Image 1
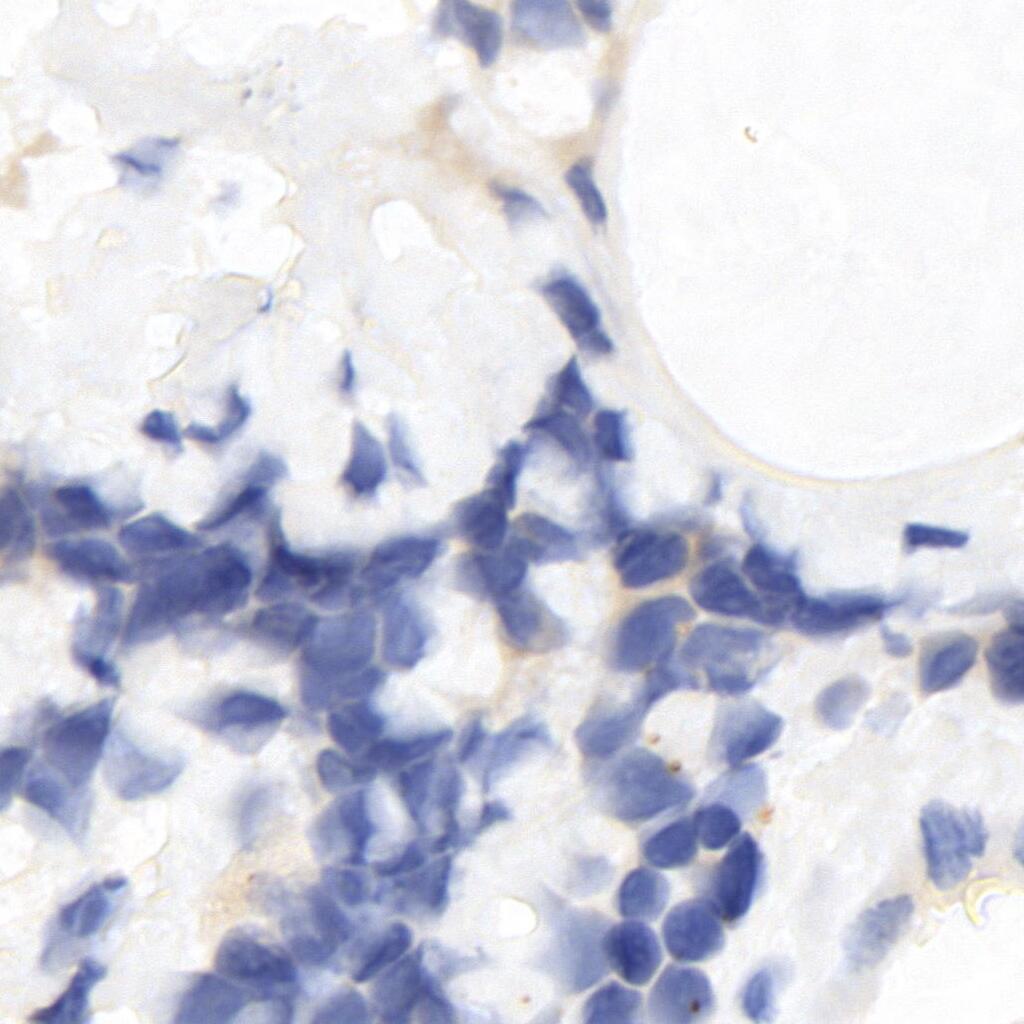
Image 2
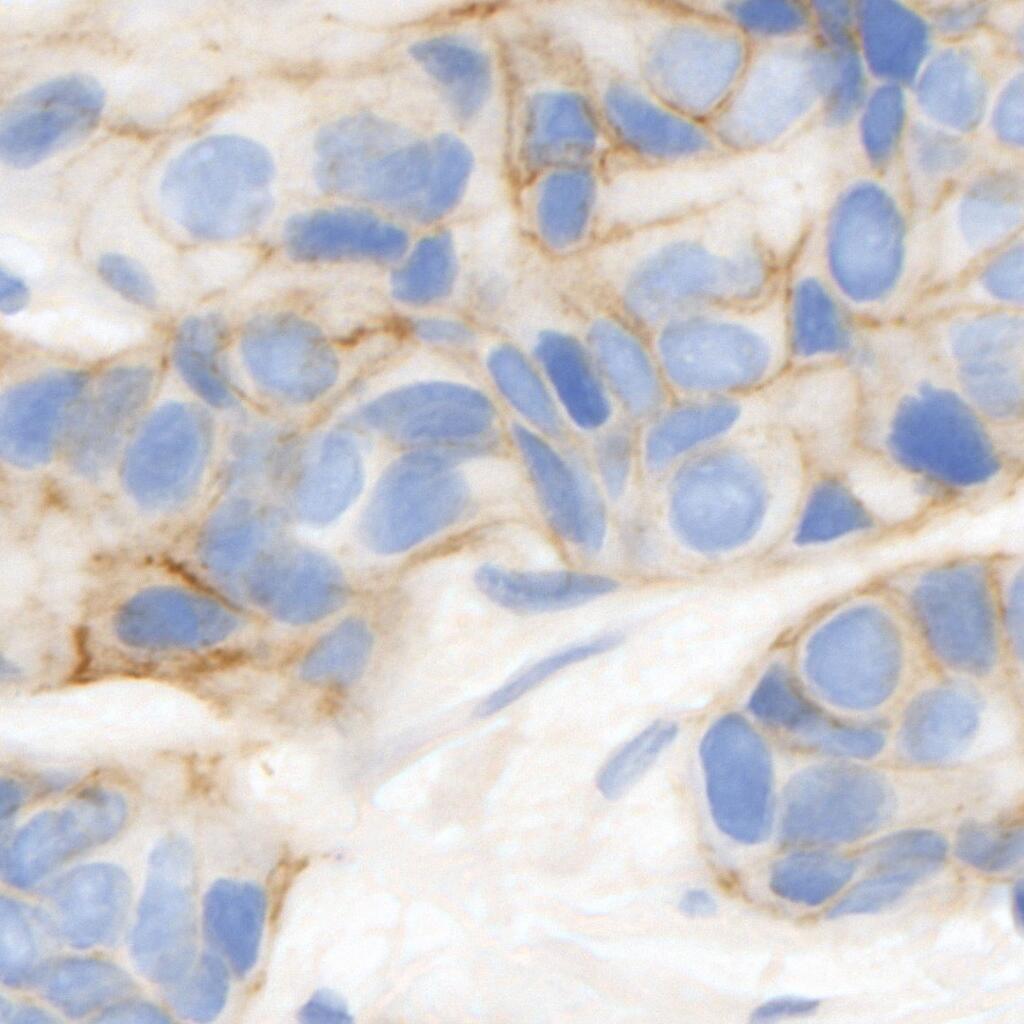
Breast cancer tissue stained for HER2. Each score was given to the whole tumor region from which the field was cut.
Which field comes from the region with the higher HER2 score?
The region of Image 2 (1+) scores higher than the region of Image 1 (0).
Image 1: negative.
Image 2: negative.